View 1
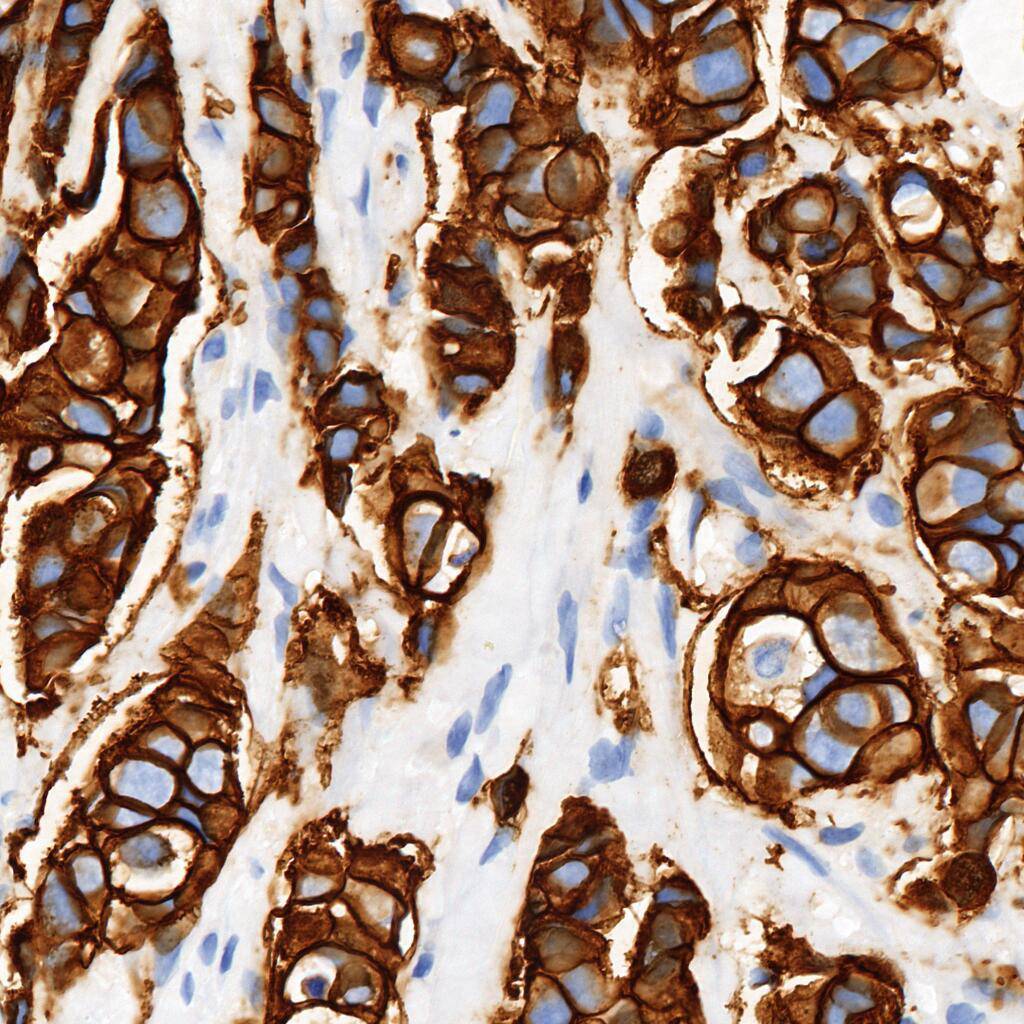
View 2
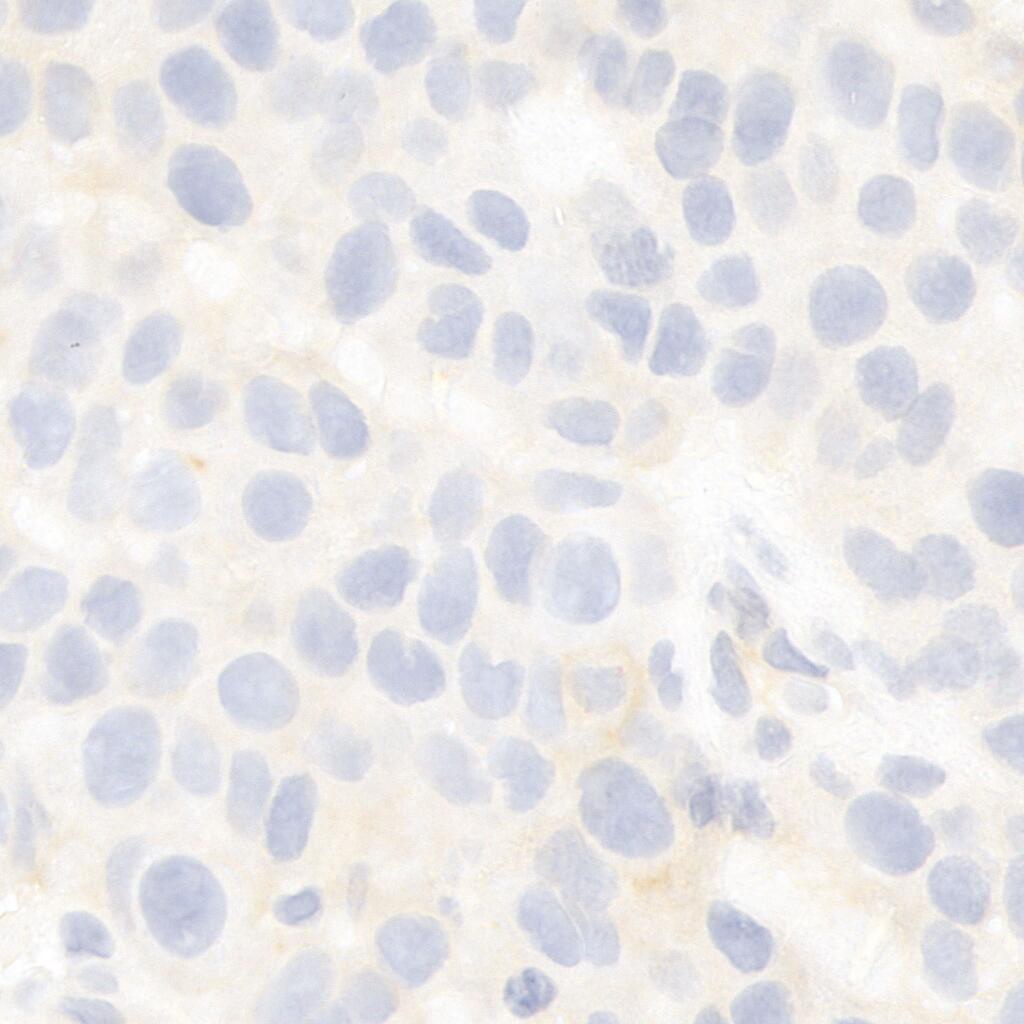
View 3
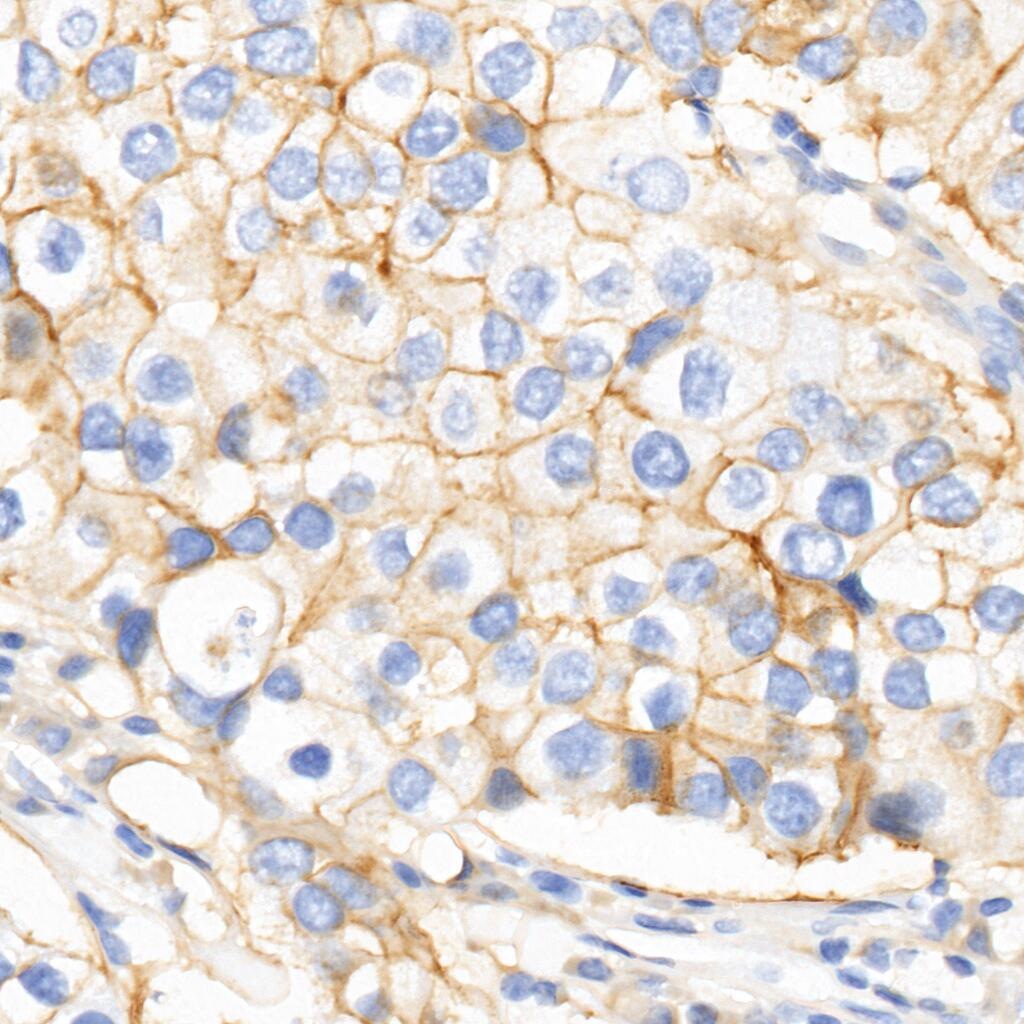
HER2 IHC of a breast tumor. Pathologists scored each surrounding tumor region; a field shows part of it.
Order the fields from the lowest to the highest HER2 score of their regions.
View 2 (0), View 3 (2+), View 1 (3+).
View 1: positive.
View 2: negative.
View 3: equivocal.